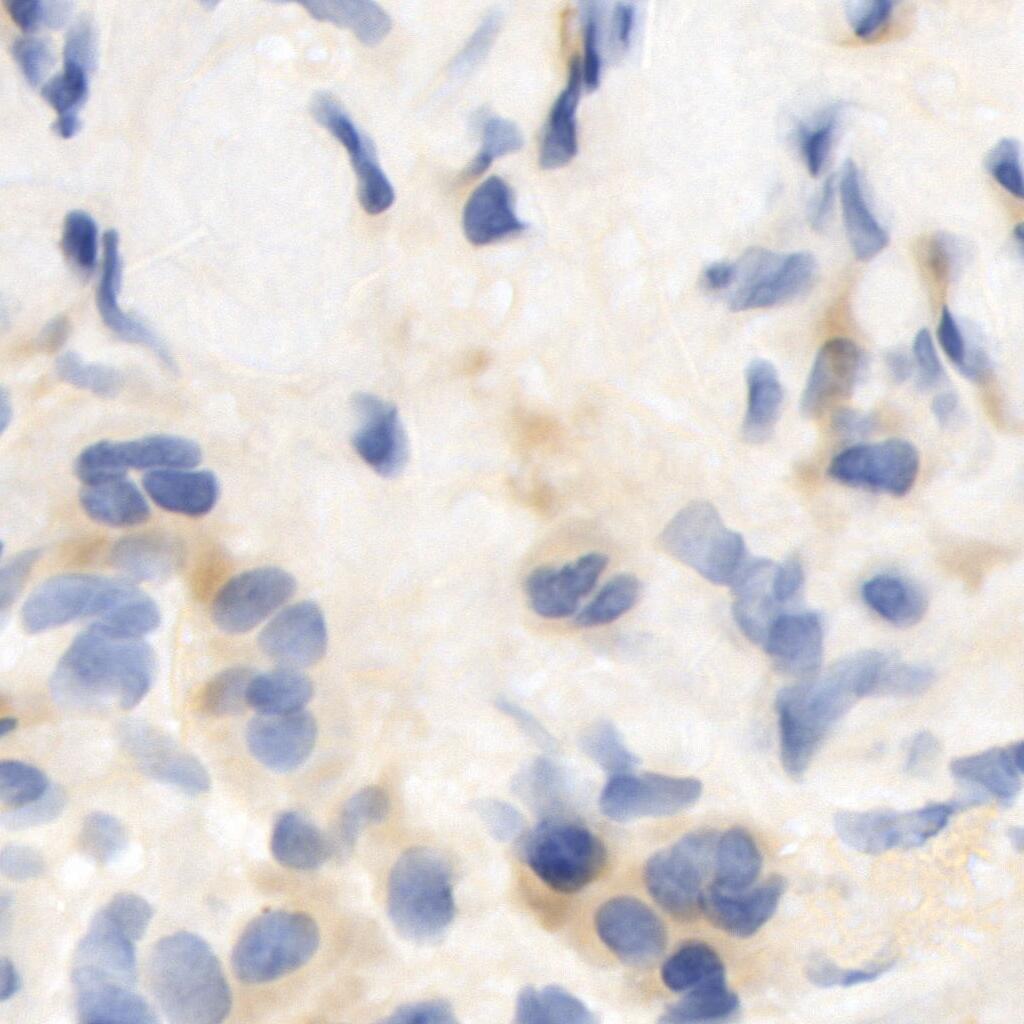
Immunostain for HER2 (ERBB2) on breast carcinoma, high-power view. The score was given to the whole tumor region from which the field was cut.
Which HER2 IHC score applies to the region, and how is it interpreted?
The region is negative for HER2 by immunohistochemistry (score 0).